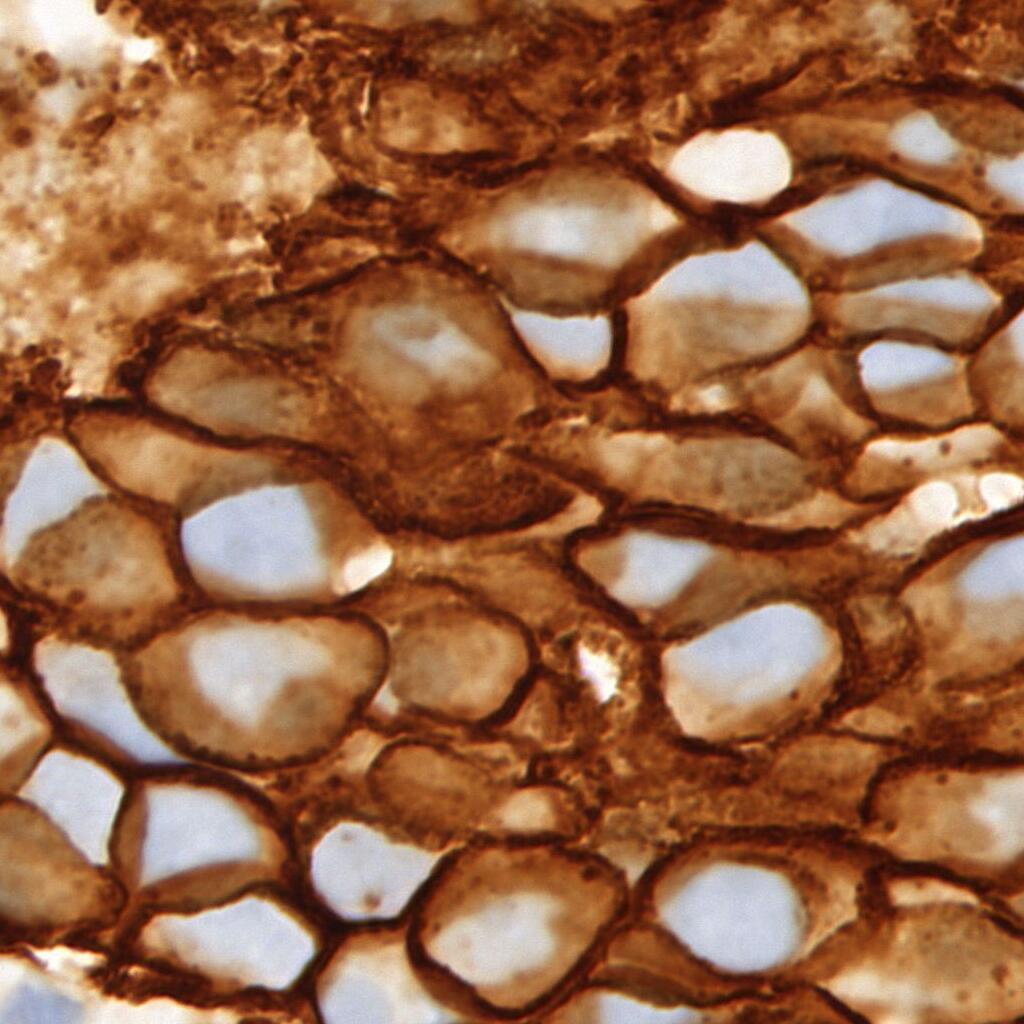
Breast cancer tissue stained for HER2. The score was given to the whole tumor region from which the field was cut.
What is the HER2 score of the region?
The region scores 3+, which is positive. A patient's HER2 score is read over the whole tumor, not one field.